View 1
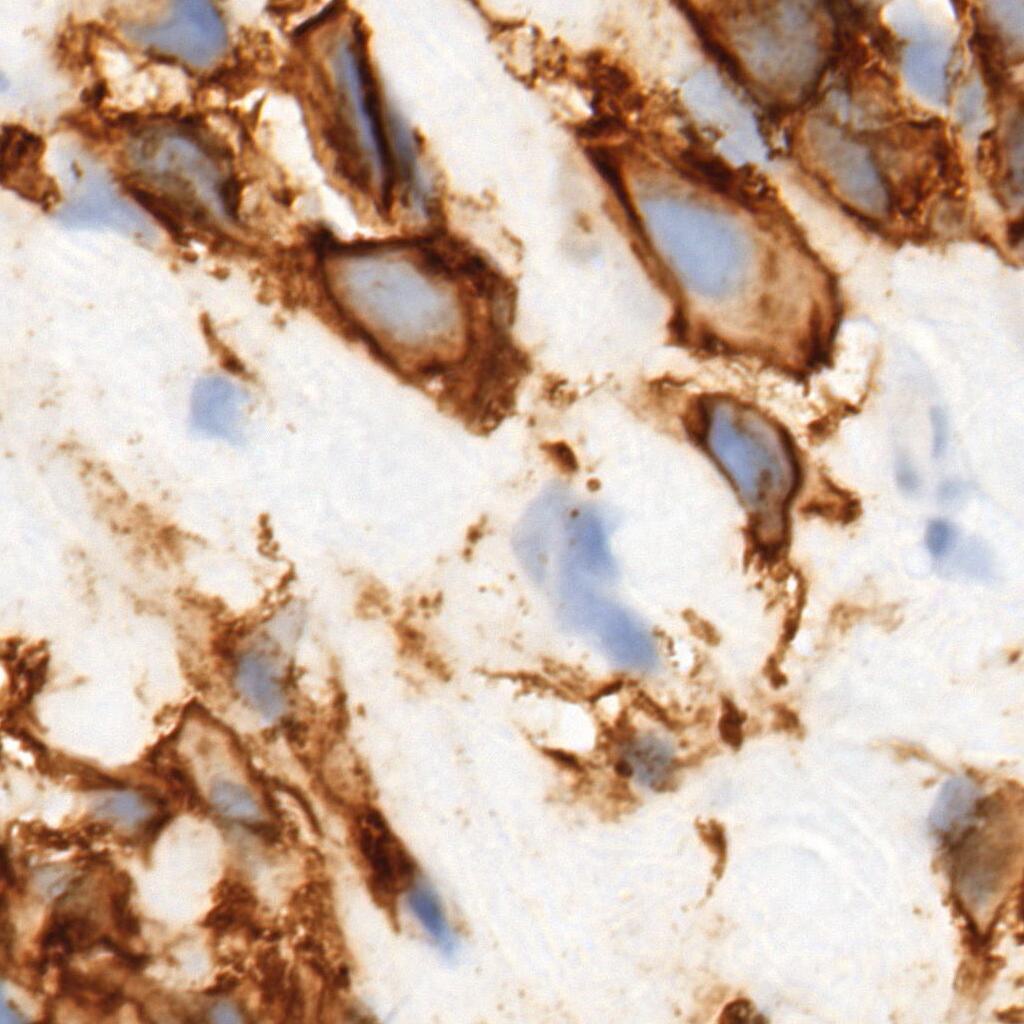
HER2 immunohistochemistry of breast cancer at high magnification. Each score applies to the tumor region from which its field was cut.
The region scores 3+, a score defined as strong, complete circumferential membrane staining in more than 10% of tumor cells. The result is positive.
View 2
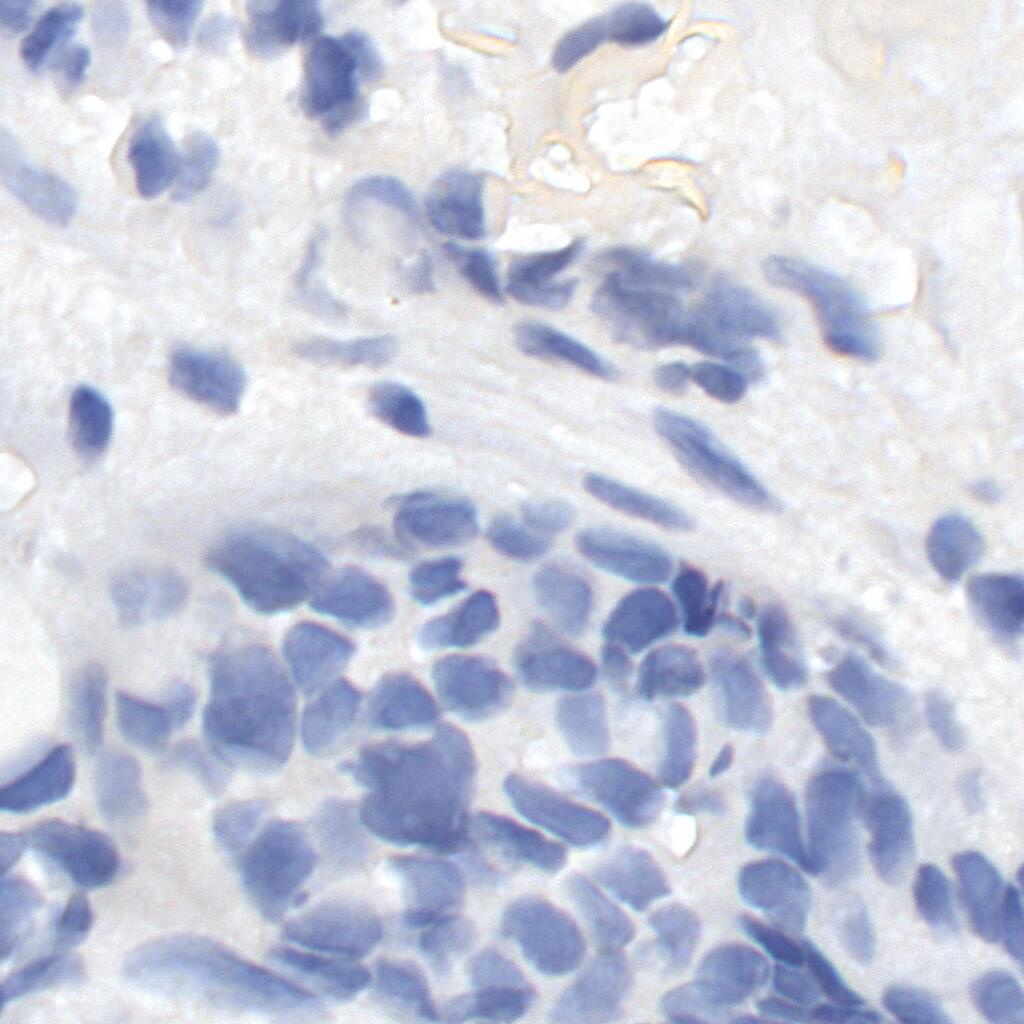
The region scores 0, which is negative.
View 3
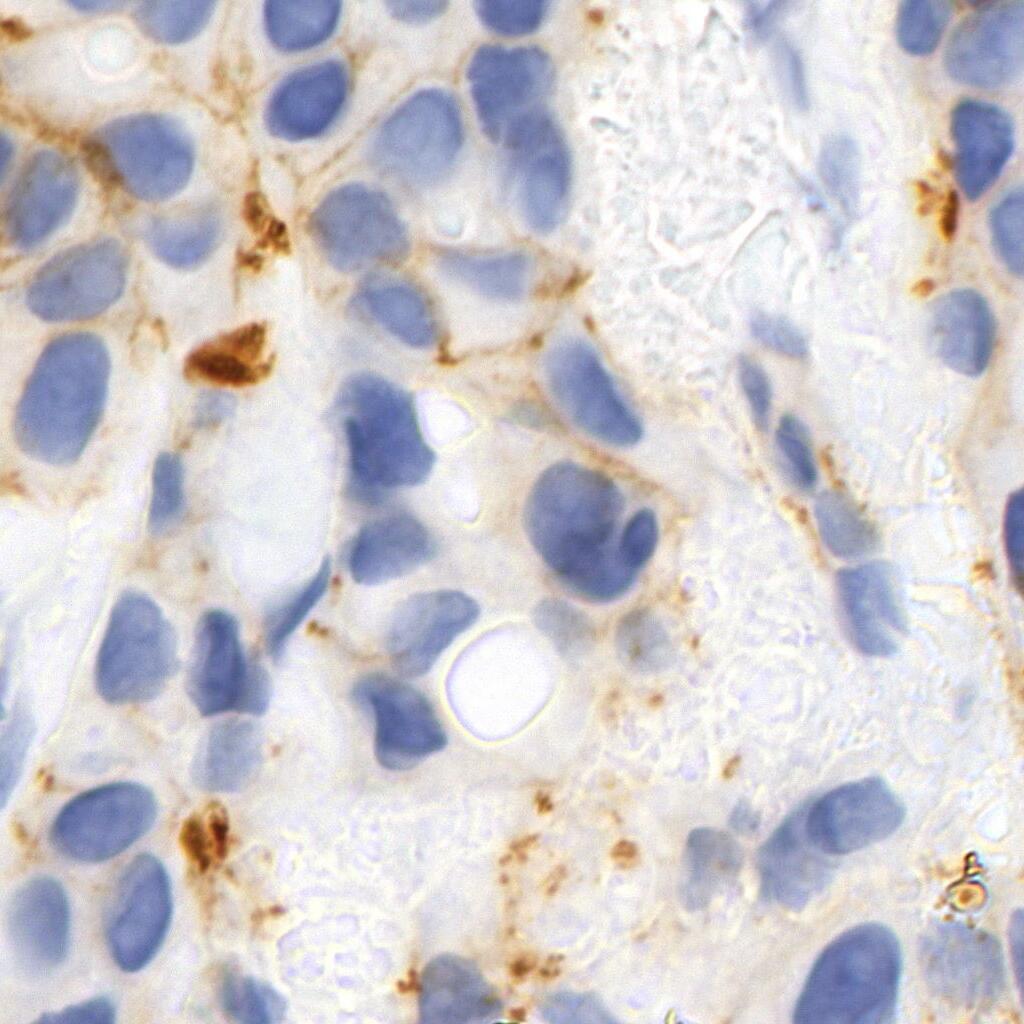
The region scores 1+, a score defined as faint or weak, incomplete membrane staining. The result is negative.